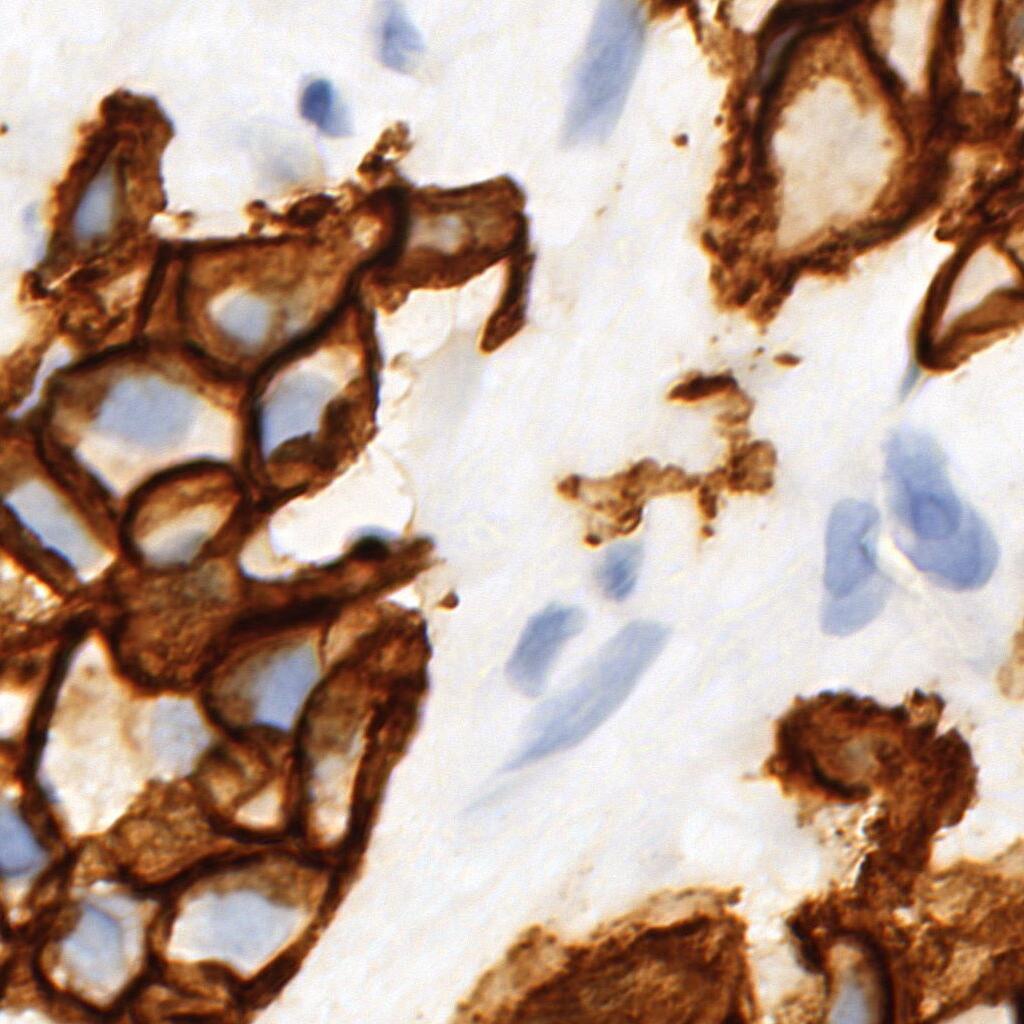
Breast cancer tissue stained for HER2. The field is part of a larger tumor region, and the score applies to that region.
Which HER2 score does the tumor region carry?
HER2 score of the region: 3+, positive.